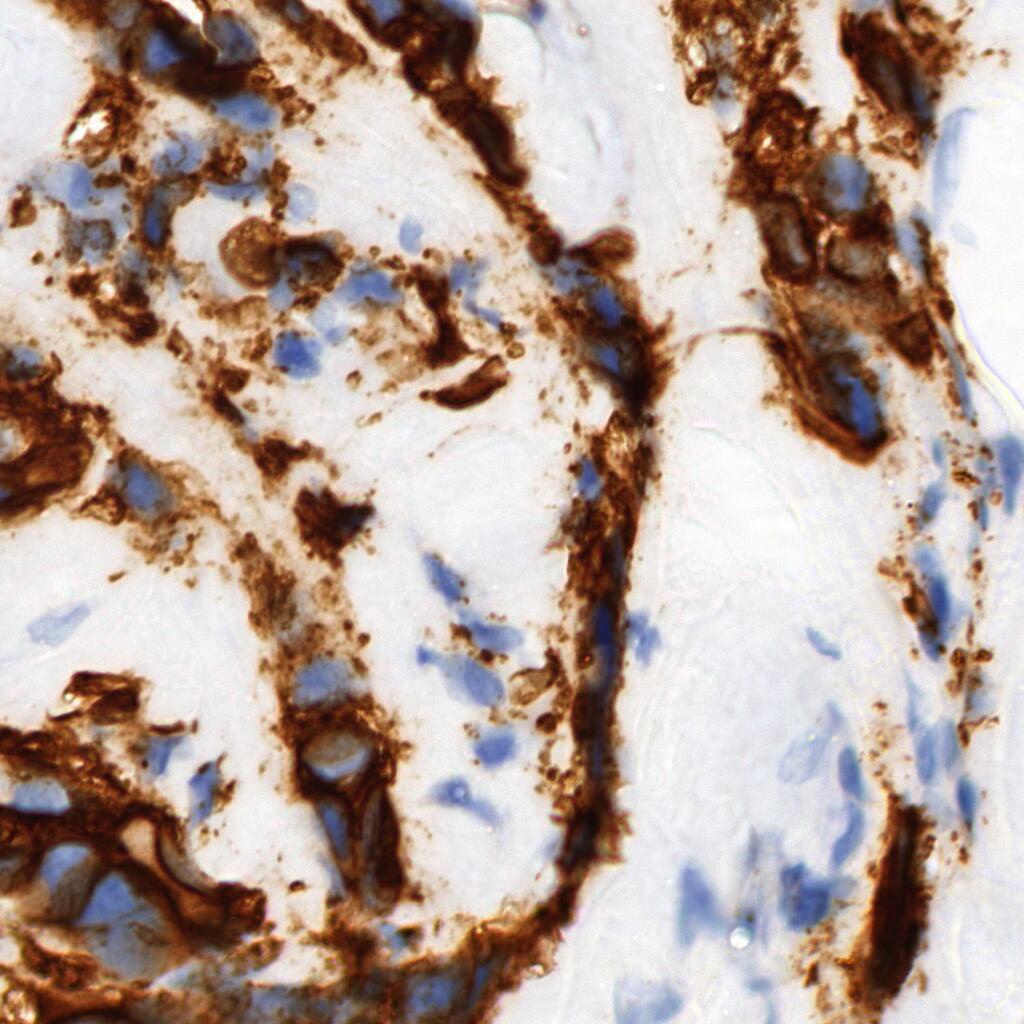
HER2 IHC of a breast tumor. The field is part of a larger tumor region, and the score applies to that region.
Region's HER2 IHC score: 3+
Interpretation: positive